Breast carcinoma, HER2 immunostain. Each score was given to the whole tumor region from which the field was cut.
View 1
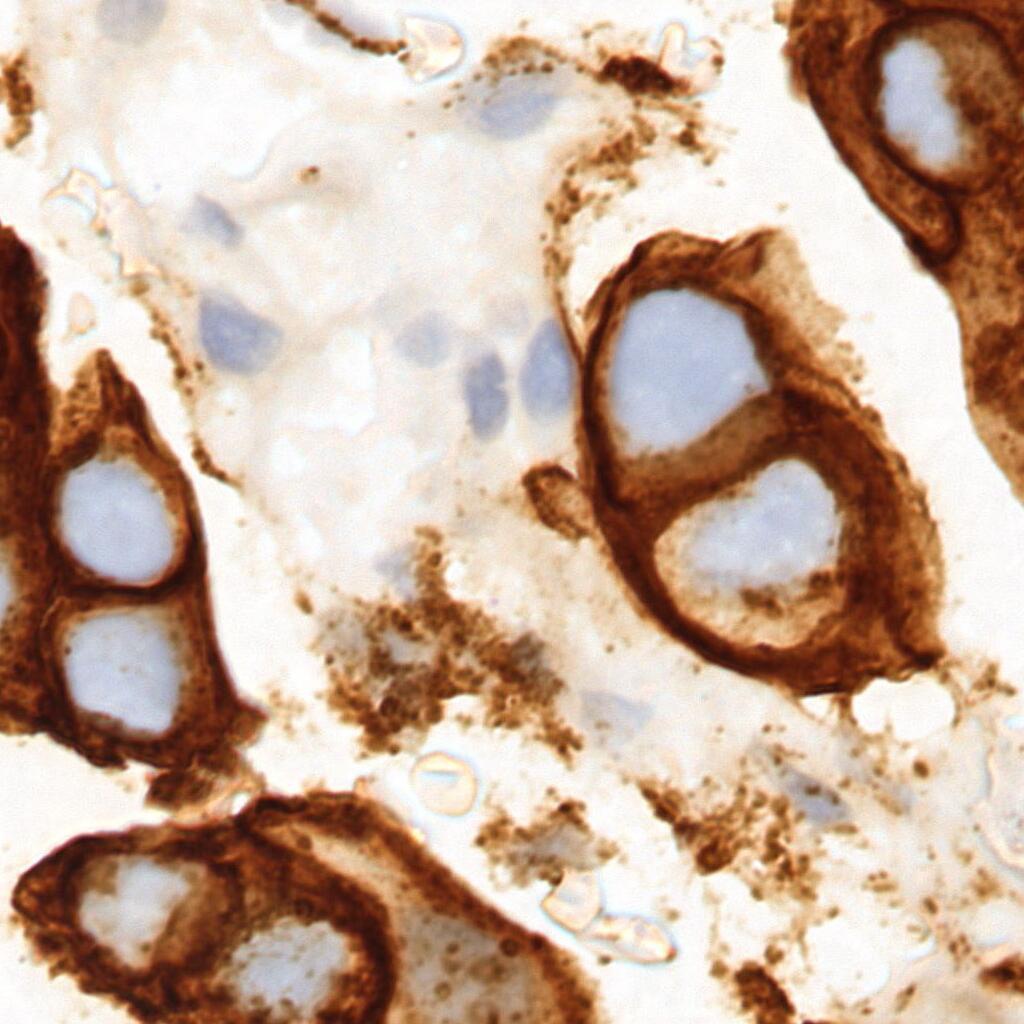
IHC score of the tumor region: 3+, positive.
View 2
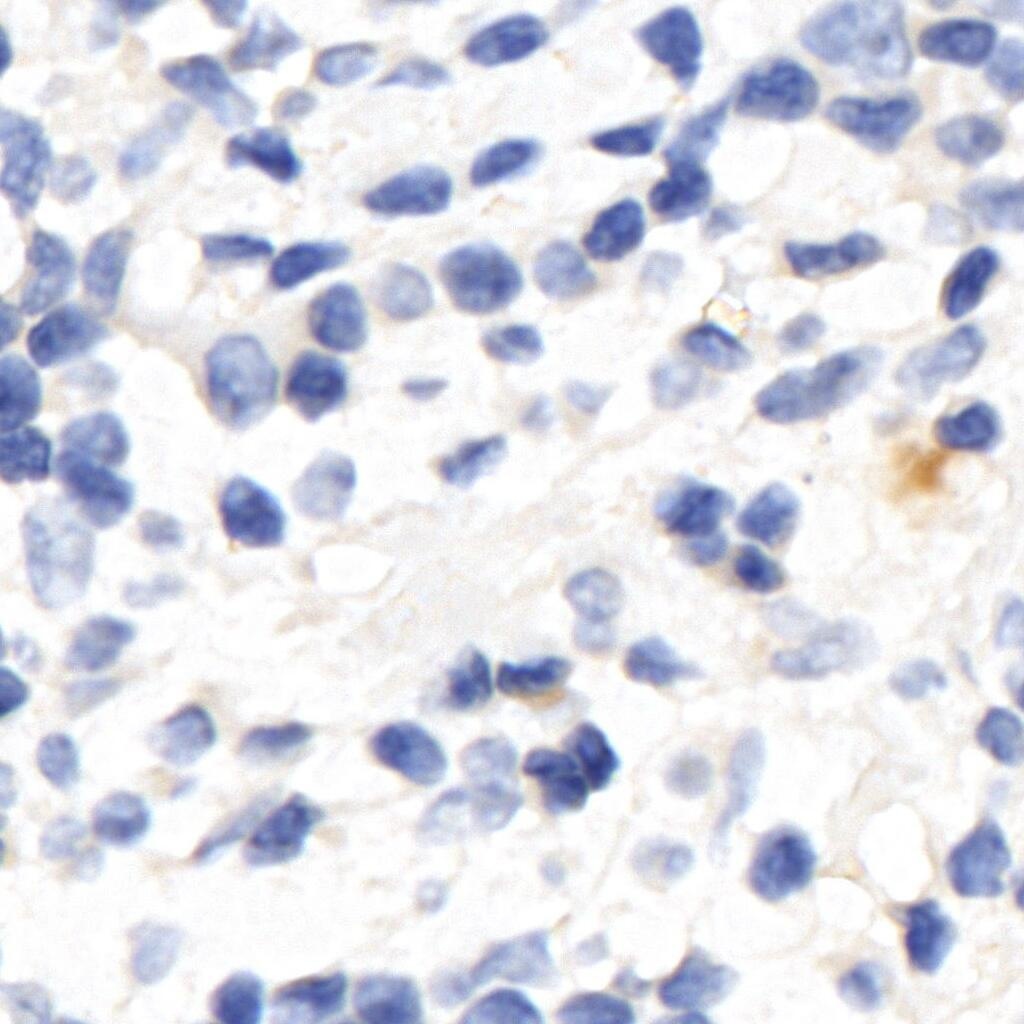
The region is negative for HER2 by immunohistochemistry (score 0).
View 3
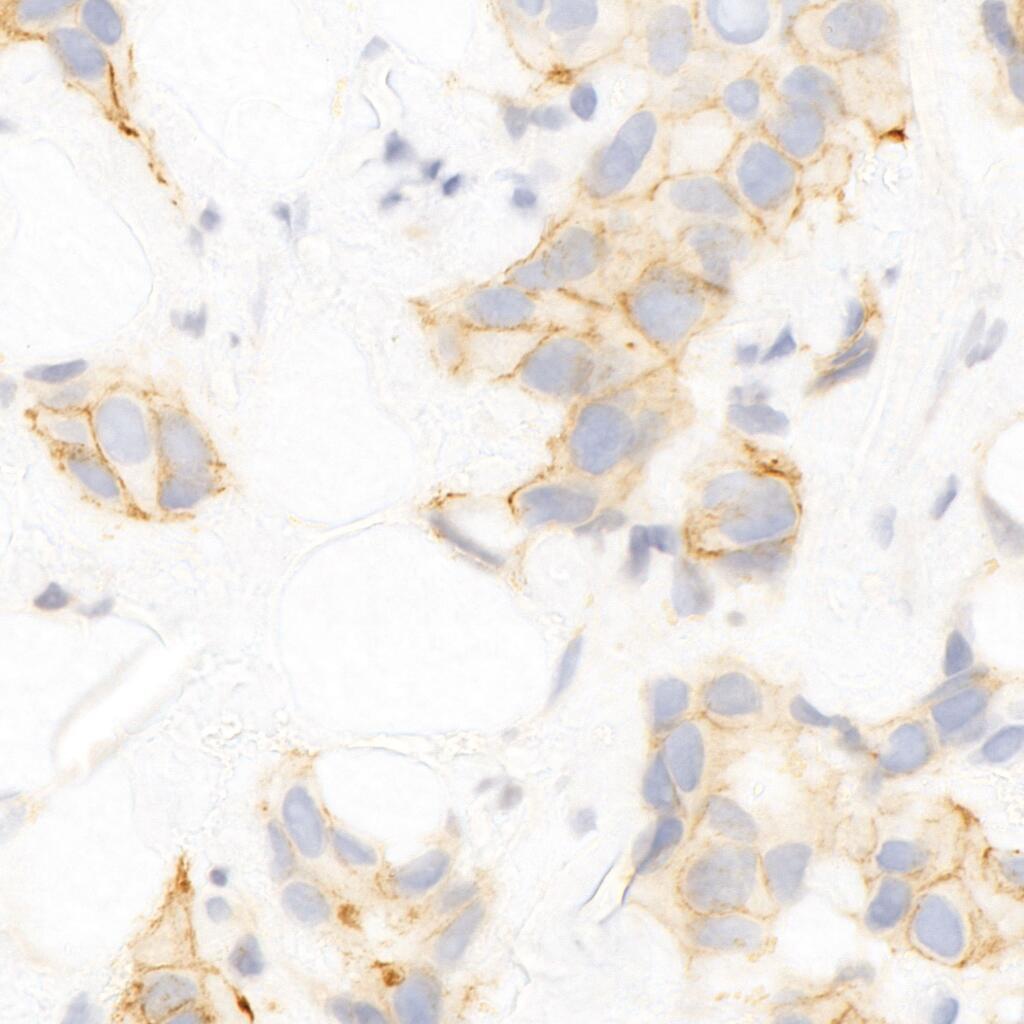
Region's HER2 IHC score: 1+ (negative).